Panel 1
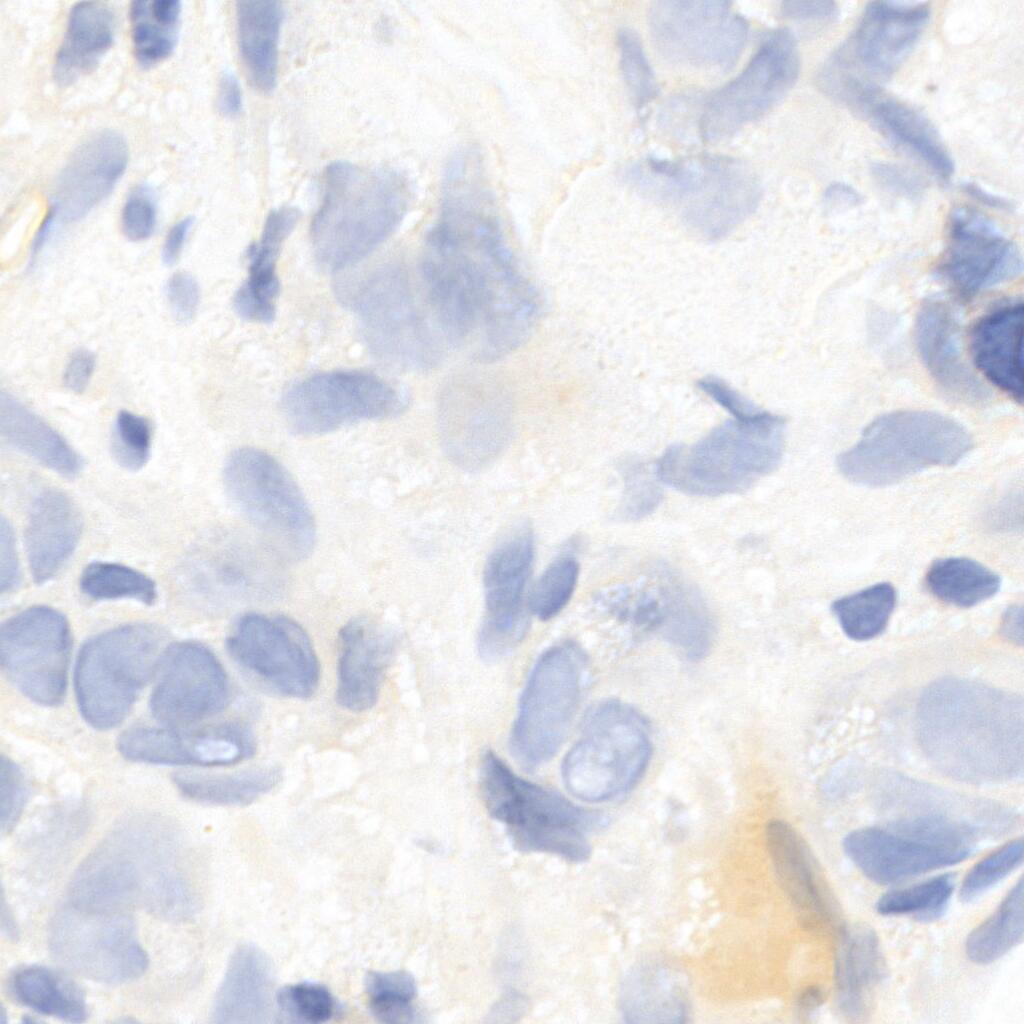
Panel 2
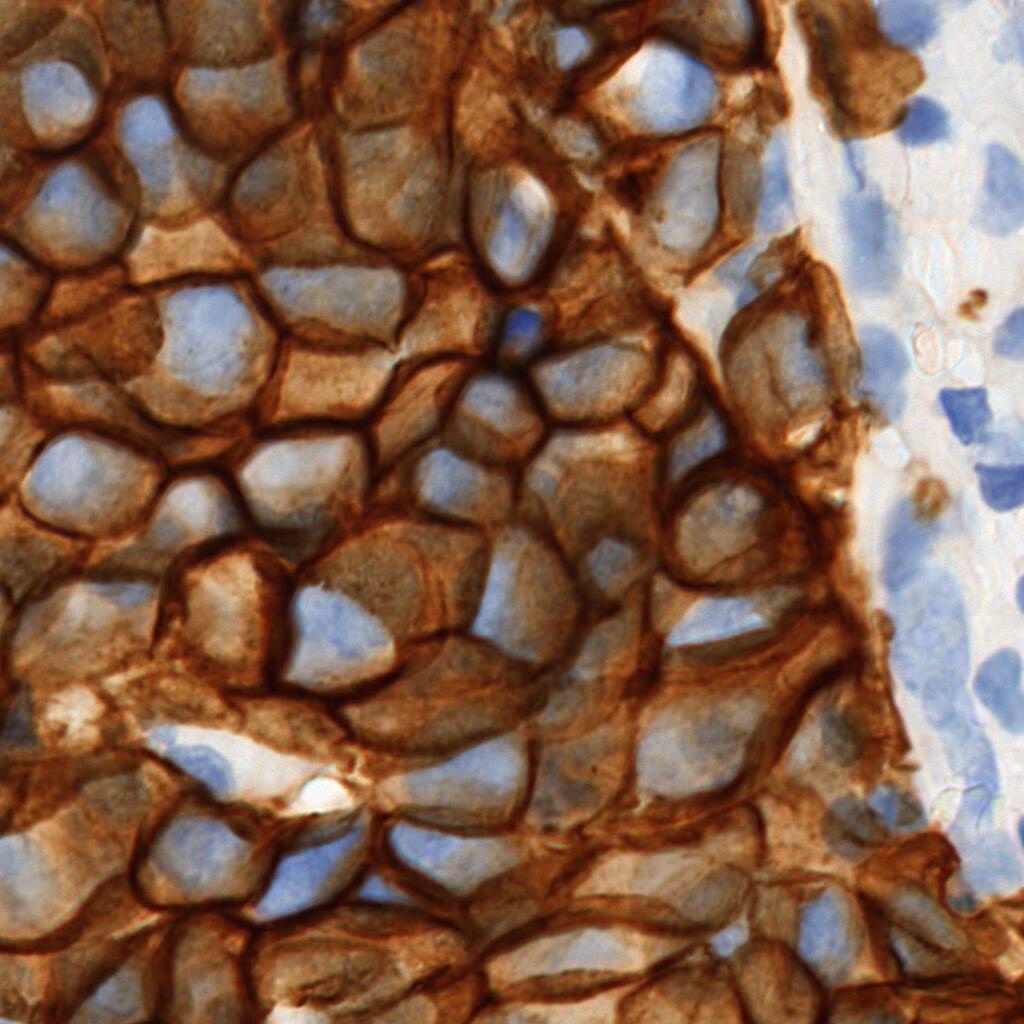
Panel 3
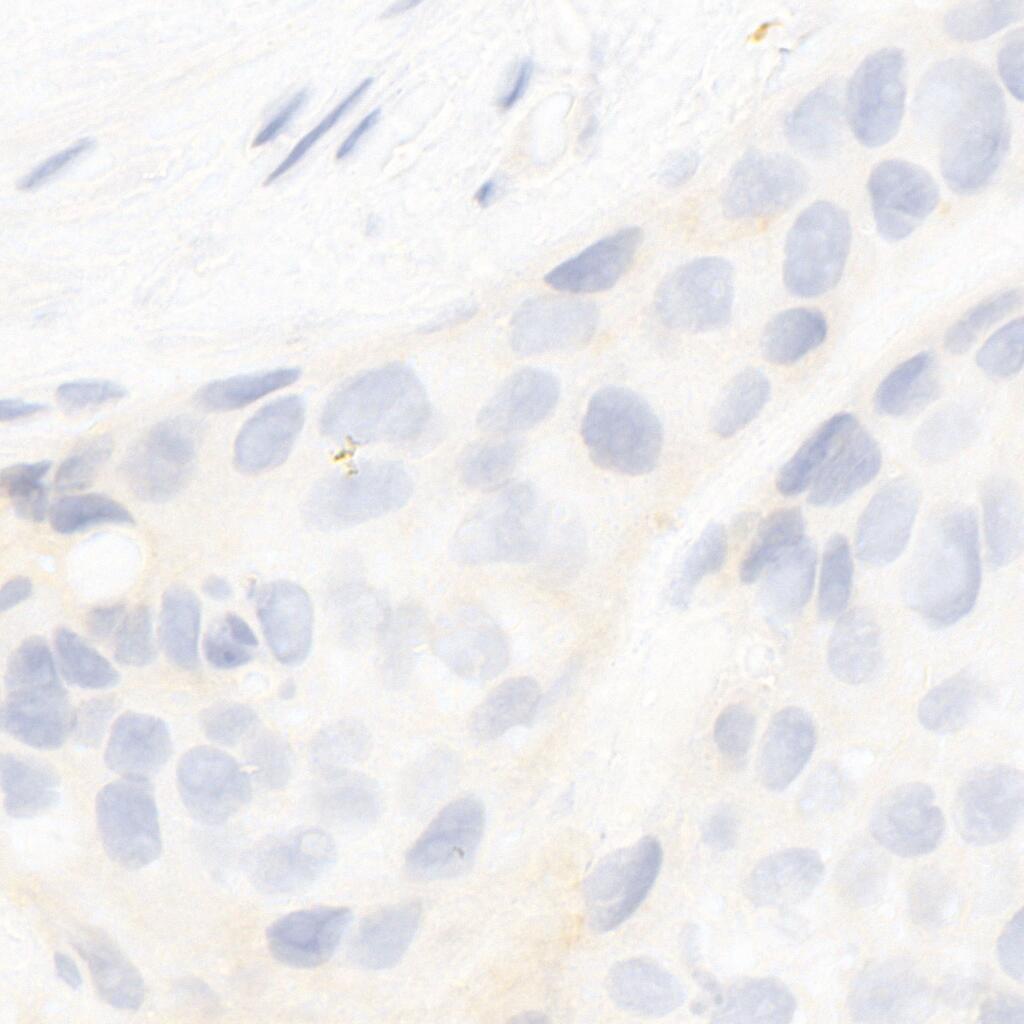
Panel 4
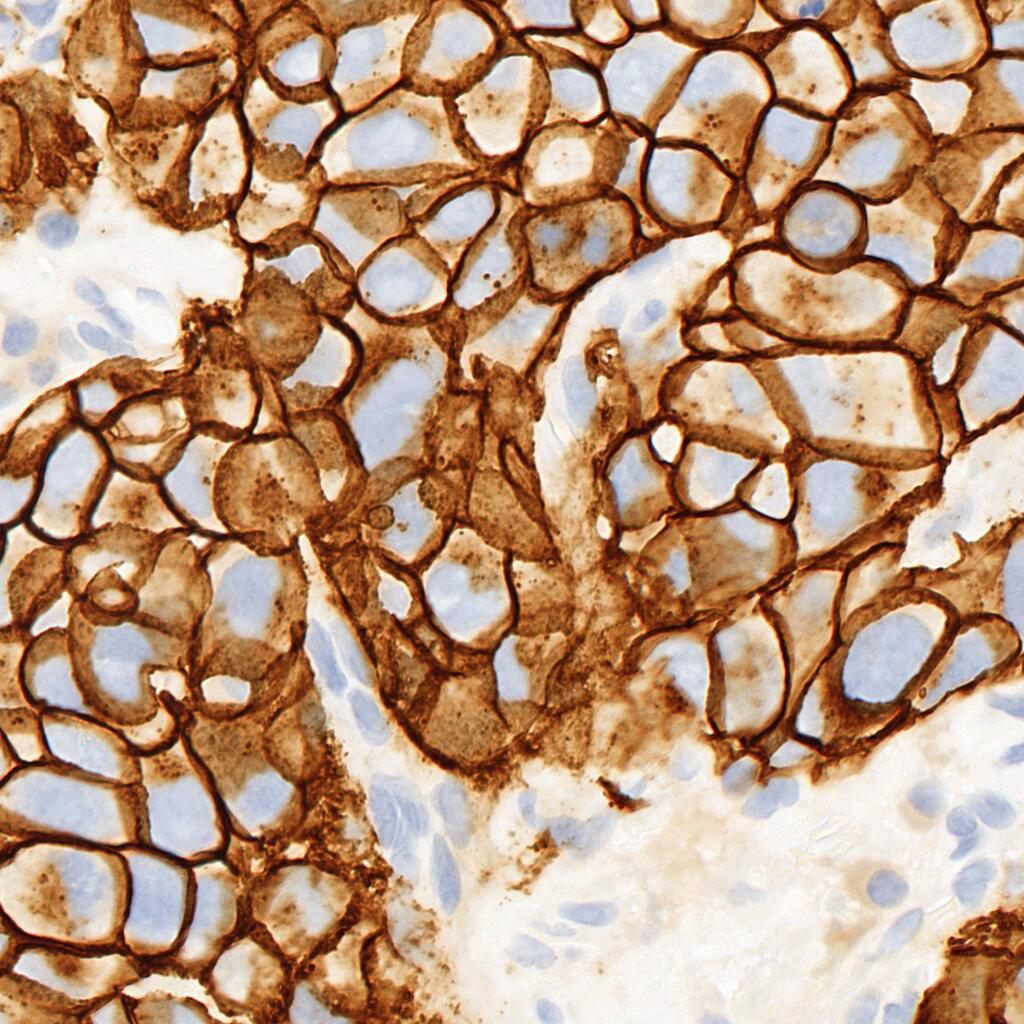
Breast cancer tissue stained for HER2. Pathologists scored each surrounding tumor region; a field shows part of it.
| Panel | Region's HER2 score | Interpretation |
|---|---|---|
| 1 | 0 | negative |
| 2 | 3+ | positive |
| 3 | 0 | negative |
| 4 | 3+ | positive |